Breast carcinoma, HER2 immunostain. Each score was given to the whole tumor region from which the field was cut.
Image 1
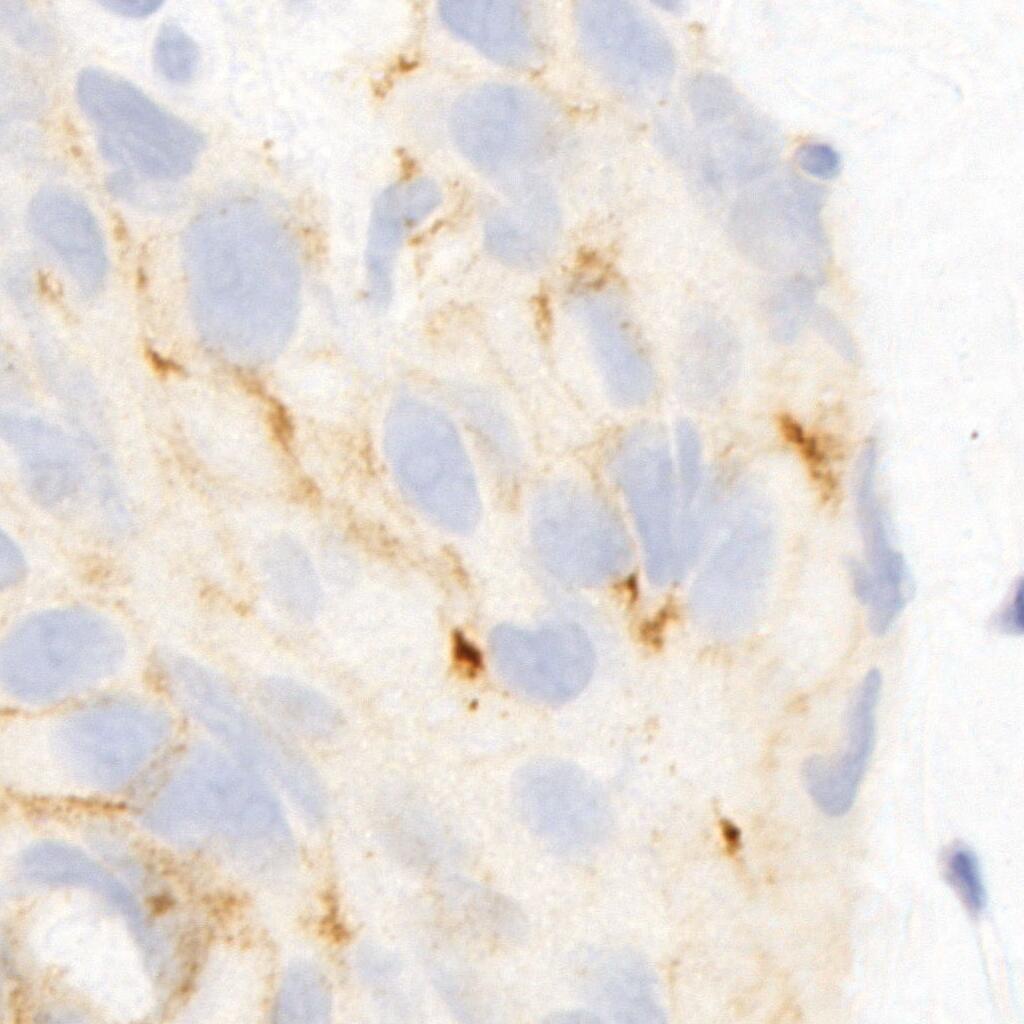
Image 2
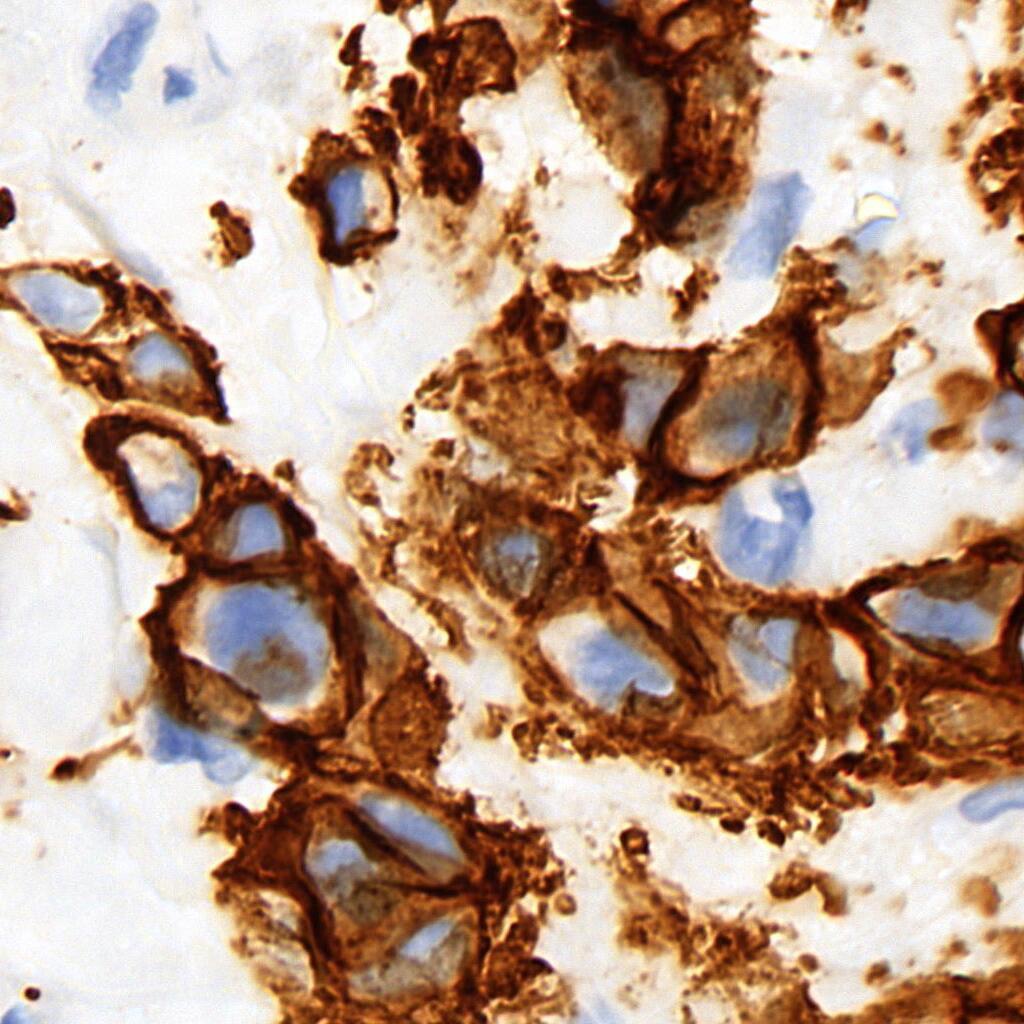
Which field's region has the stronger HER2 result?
The region of Image 2 (3+) scores higher than the region of Image 1 (1+).
Image 1: negative.
Image 2: positive.